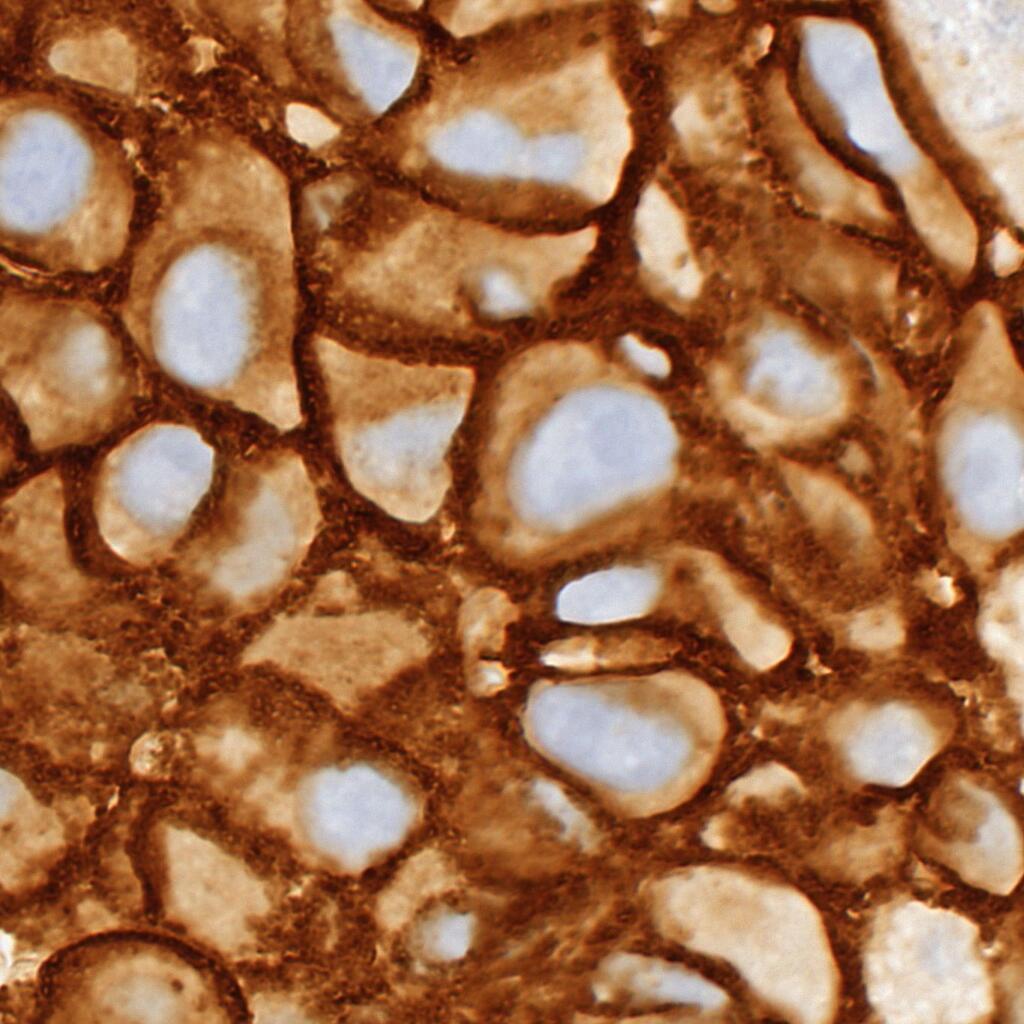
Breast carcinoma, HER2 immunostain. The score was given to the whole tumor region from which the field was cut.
Region's HER2 IHC score: 3+
Interpretation: positive